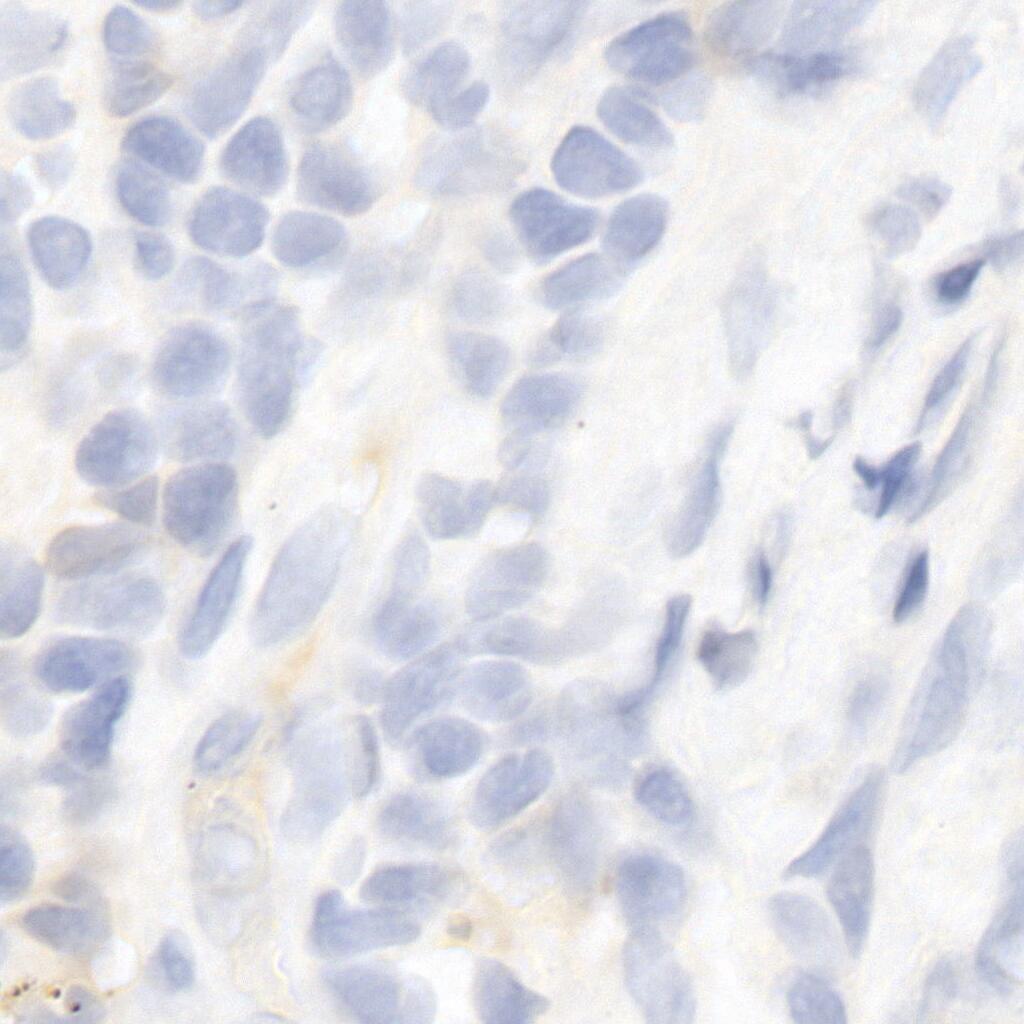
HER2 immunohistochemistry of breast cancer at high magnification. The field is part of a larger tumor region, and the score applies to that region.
{"region_her2_score": "0", "interpretation": "negative"}